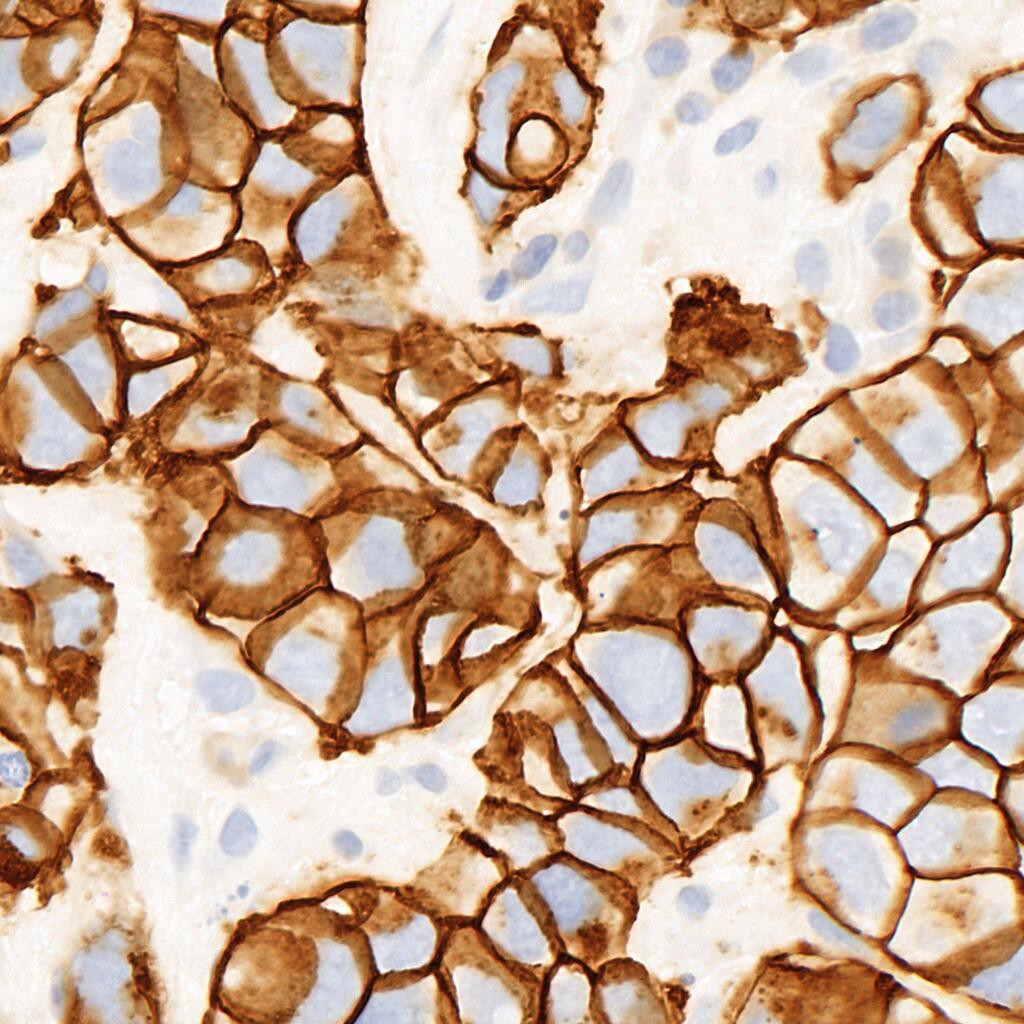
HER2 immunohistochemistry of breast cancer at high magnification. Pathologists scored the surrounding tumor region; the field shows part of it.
{"region_her2_score": "3+", "interpretation": "positive"}